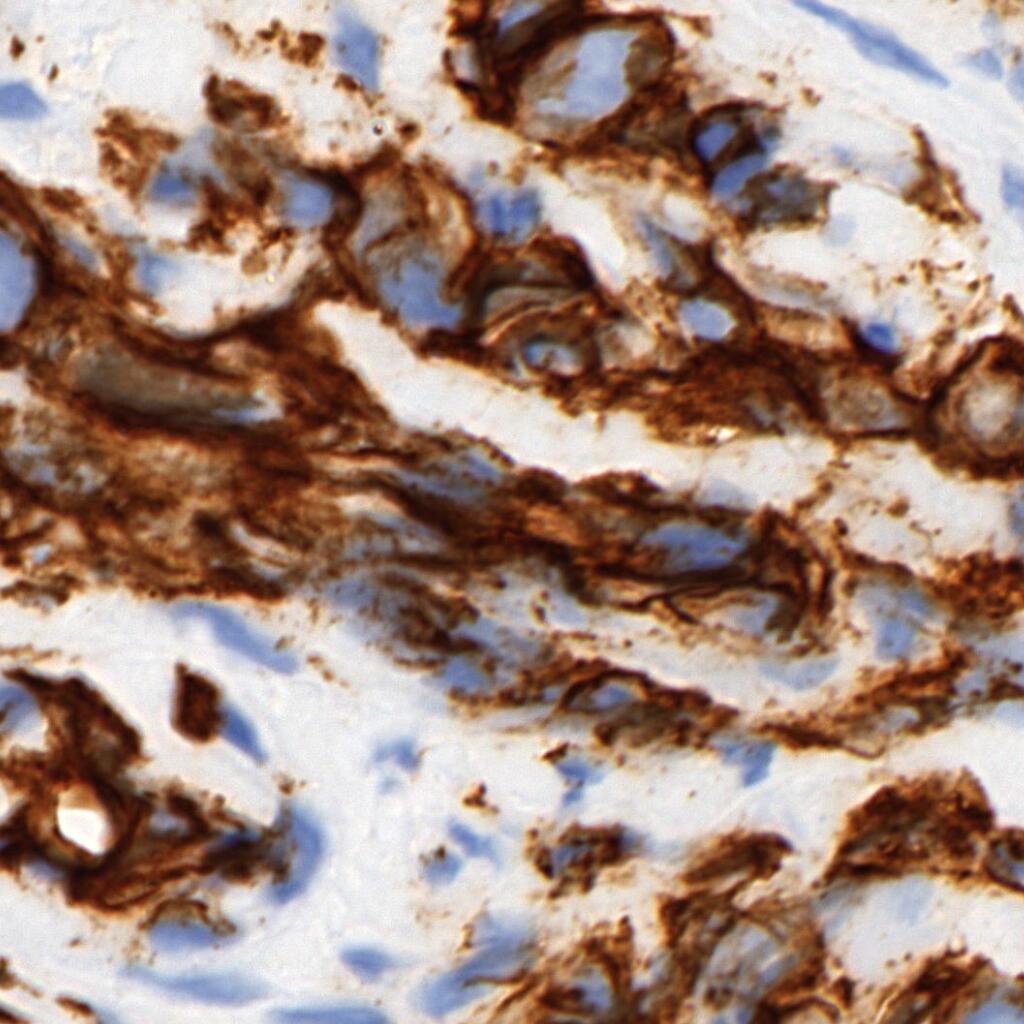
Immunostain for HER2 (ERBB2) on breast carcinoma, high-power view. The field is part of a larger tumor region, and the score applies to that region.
Region's HER2 IHC score: 3+
Interpretation: positive